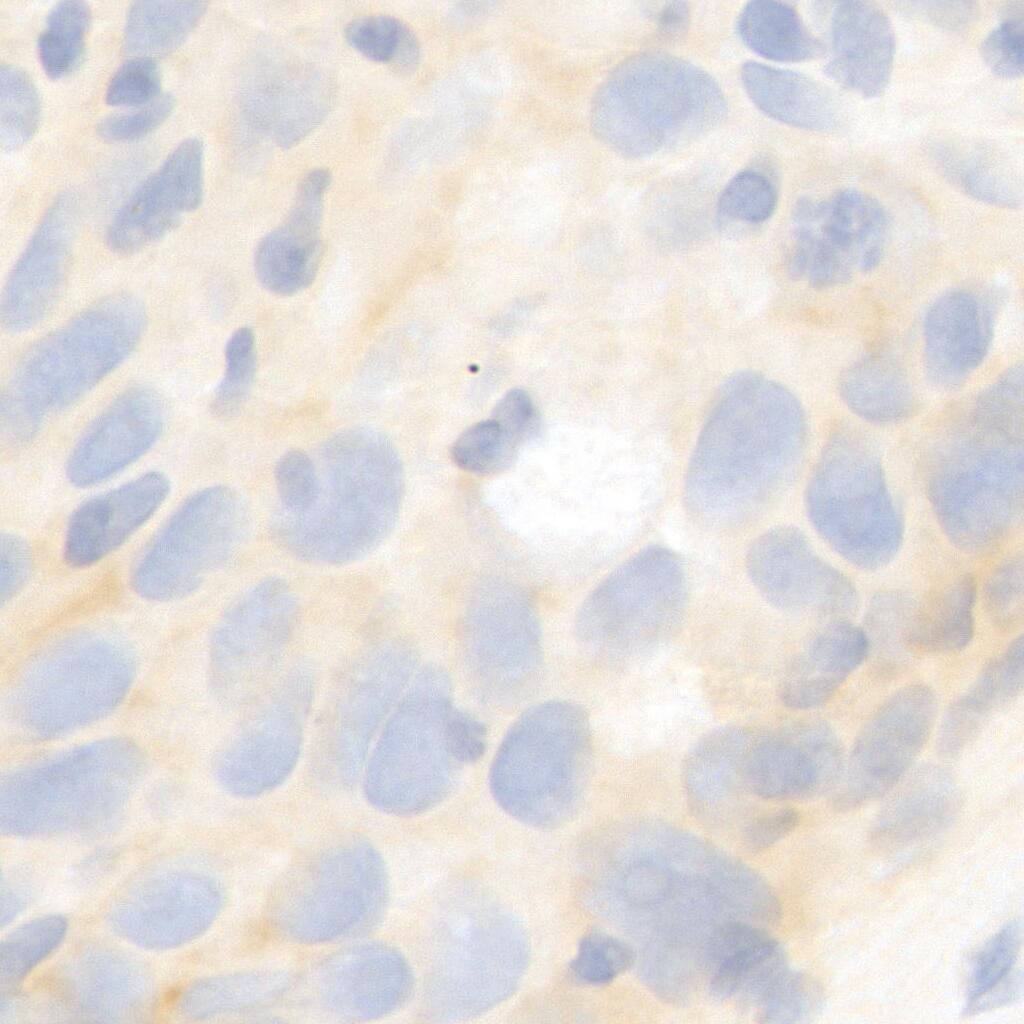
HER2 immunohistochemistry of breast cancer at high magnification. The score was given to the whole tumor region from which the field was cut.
Region's HER2 IHC score: 1+, negative.